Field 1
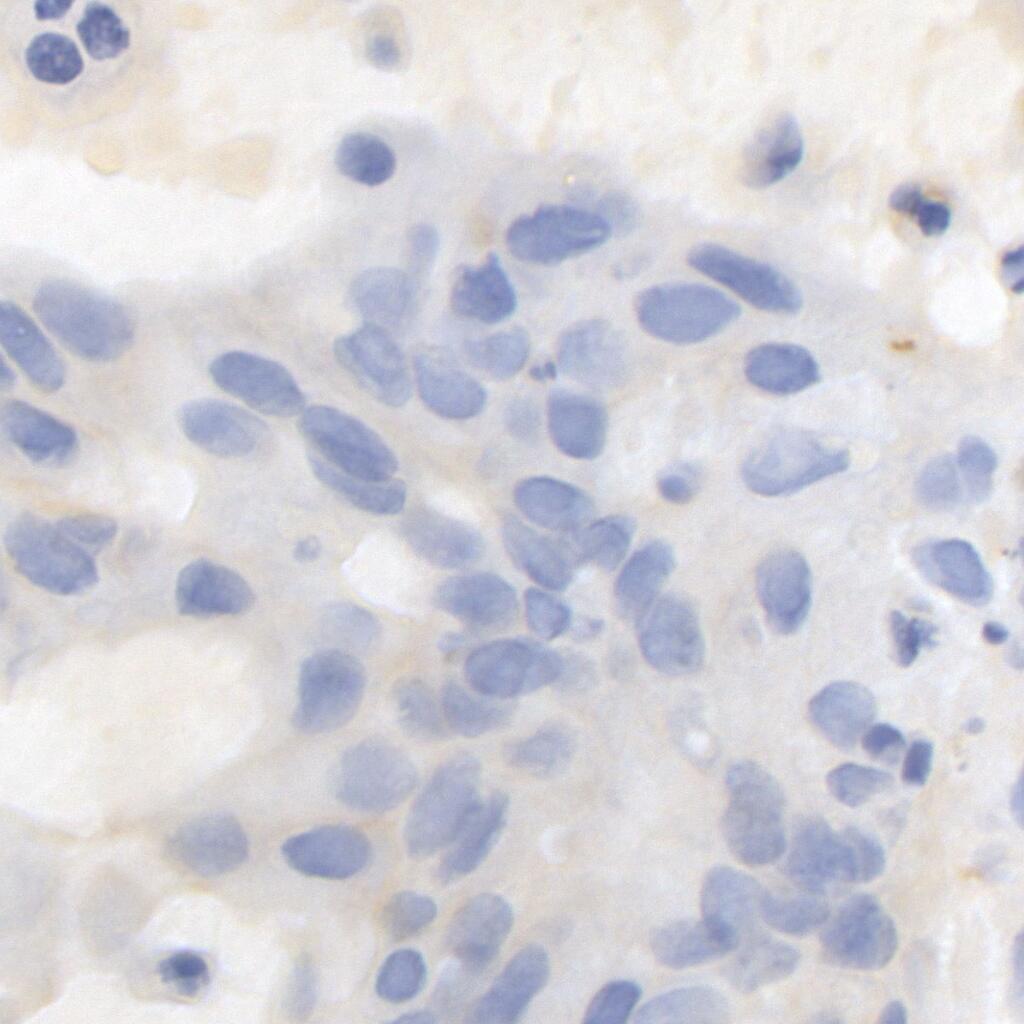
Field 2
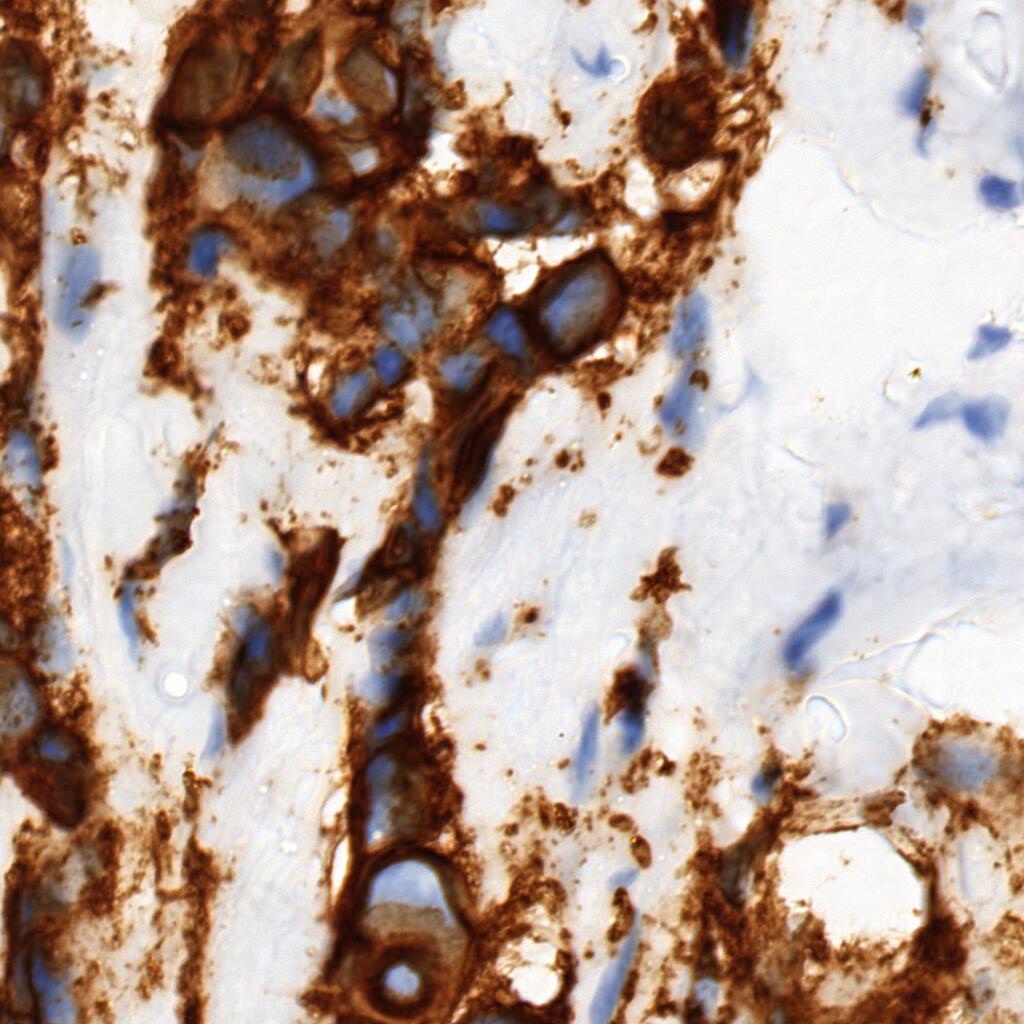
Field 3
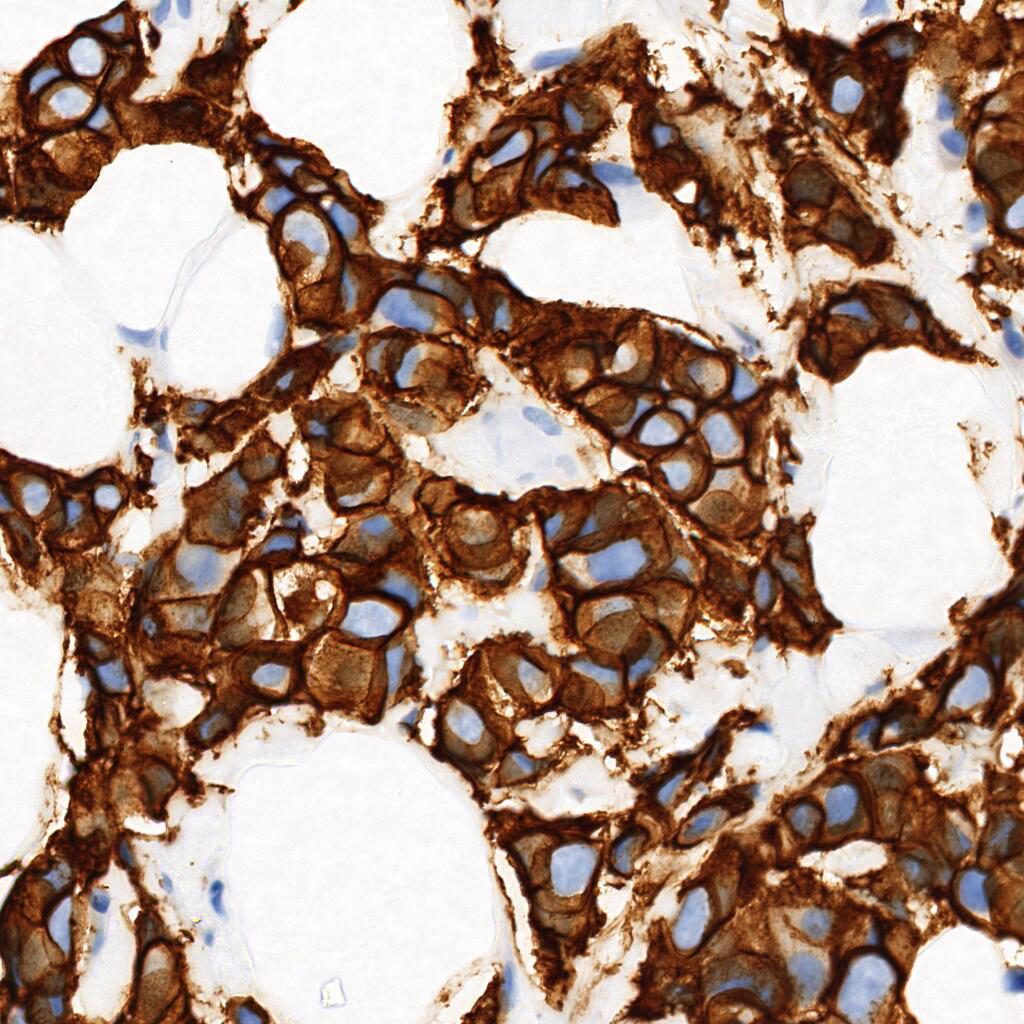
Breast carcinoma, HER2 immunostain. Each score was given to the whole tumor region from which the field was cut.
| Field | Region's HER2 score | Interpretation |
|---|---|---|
| 1 | 0 | negative |
| 2 | 3+ | positive |
| 3 | 3+ | positive |